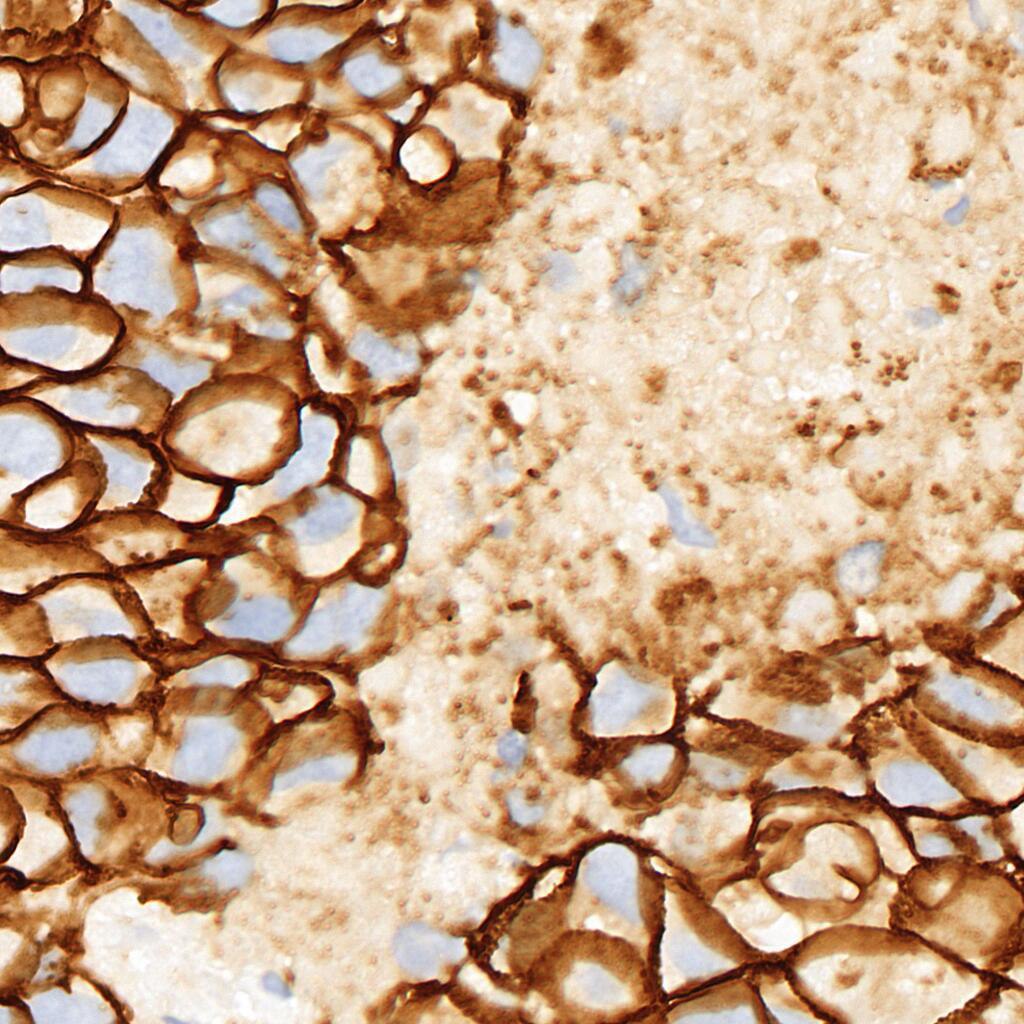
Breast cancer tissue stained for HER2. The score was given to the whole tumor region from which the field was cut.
{"region_her2_score": "3+", "interpretation": "positive"}